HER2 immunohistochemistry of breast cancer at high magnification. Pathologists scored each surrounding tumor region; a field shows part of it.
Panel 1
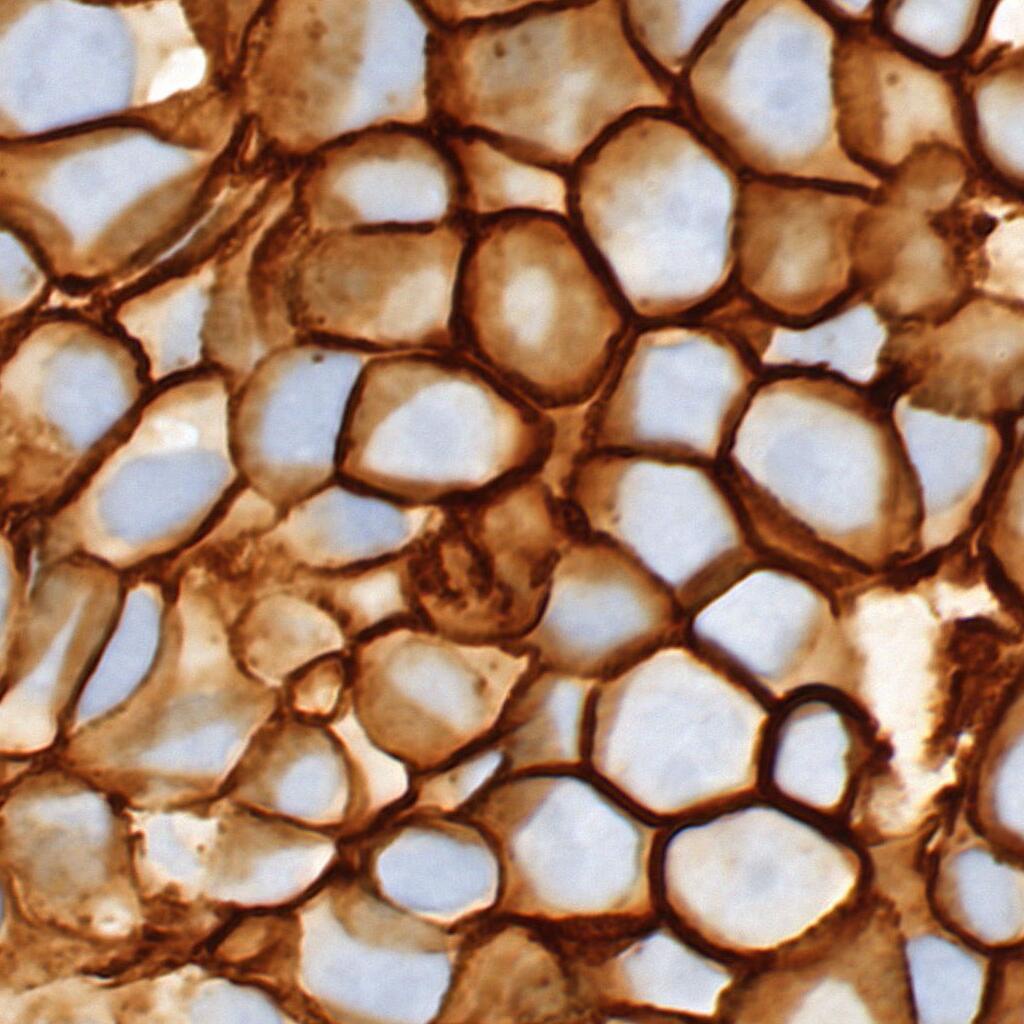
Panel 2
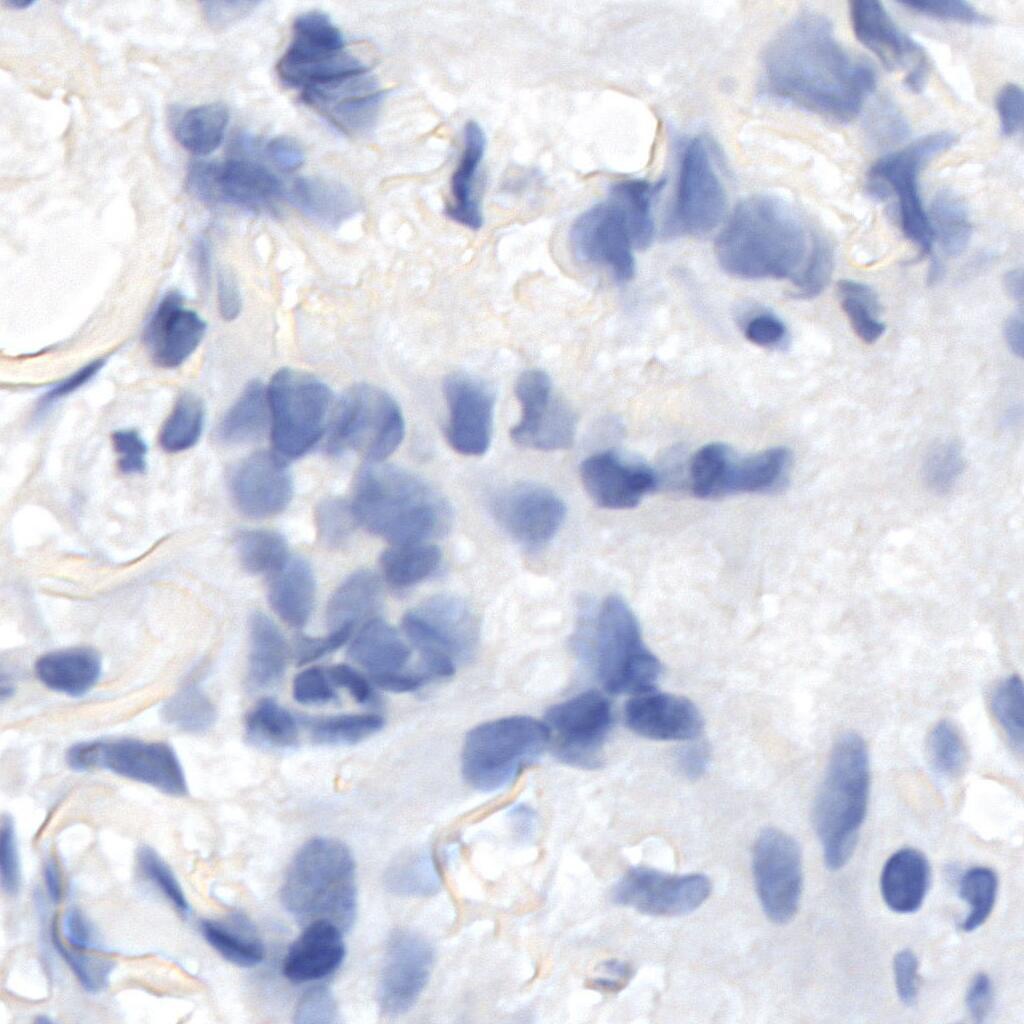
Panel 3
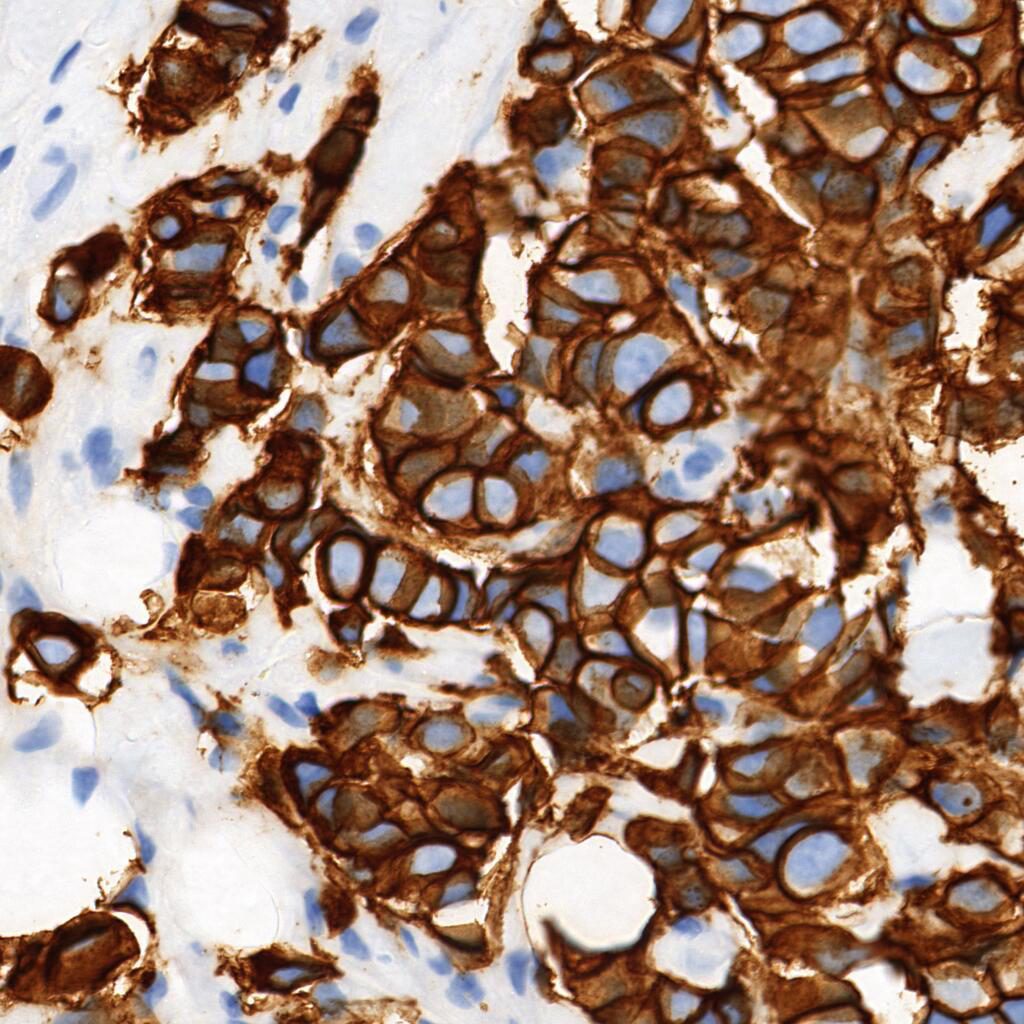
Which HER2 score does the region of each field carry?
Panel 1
The region scores 3+, which is positive.
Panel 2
IHC score of the tumor region: 0 (negative).
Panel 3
HER2 score of the region: 3+ (positive).